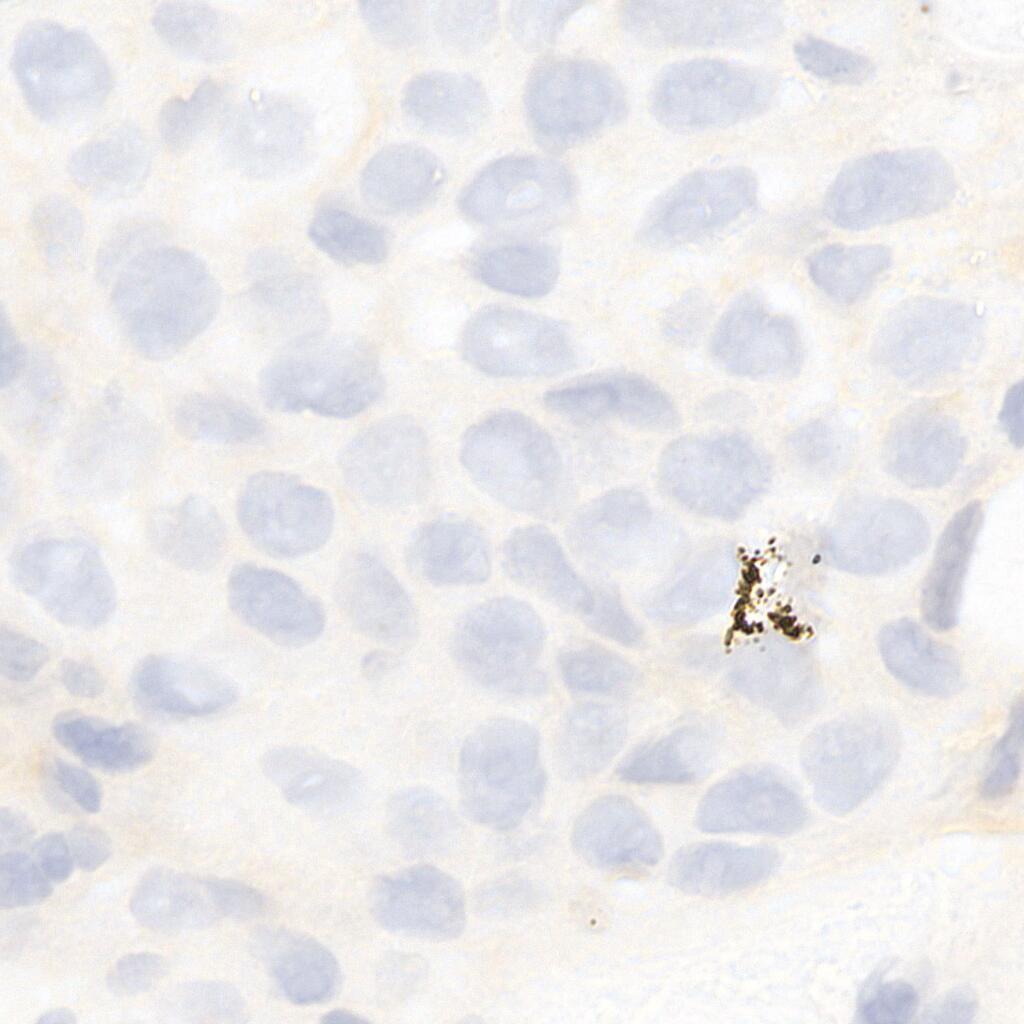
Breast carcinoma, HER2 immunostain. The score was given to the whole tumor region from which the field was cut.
IHC score of the tumor region: 0
Interpretation: negative